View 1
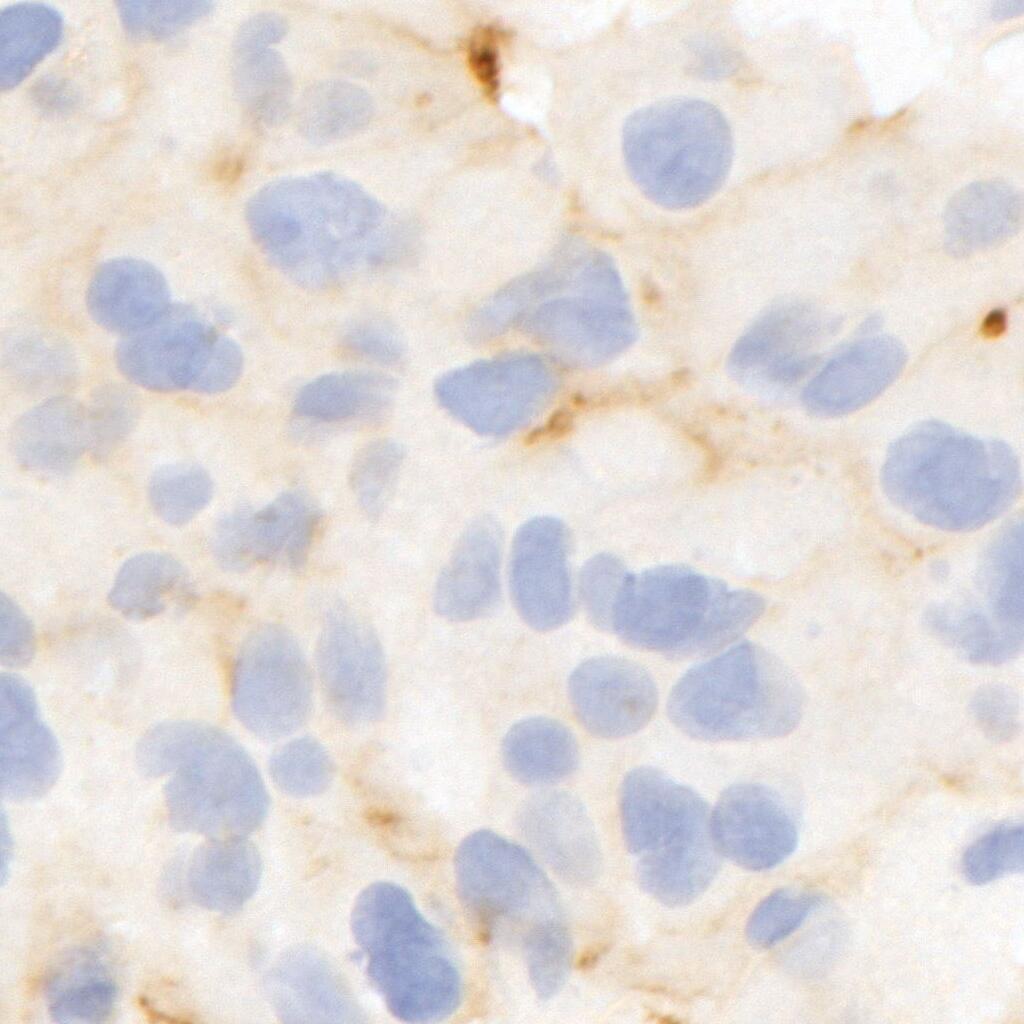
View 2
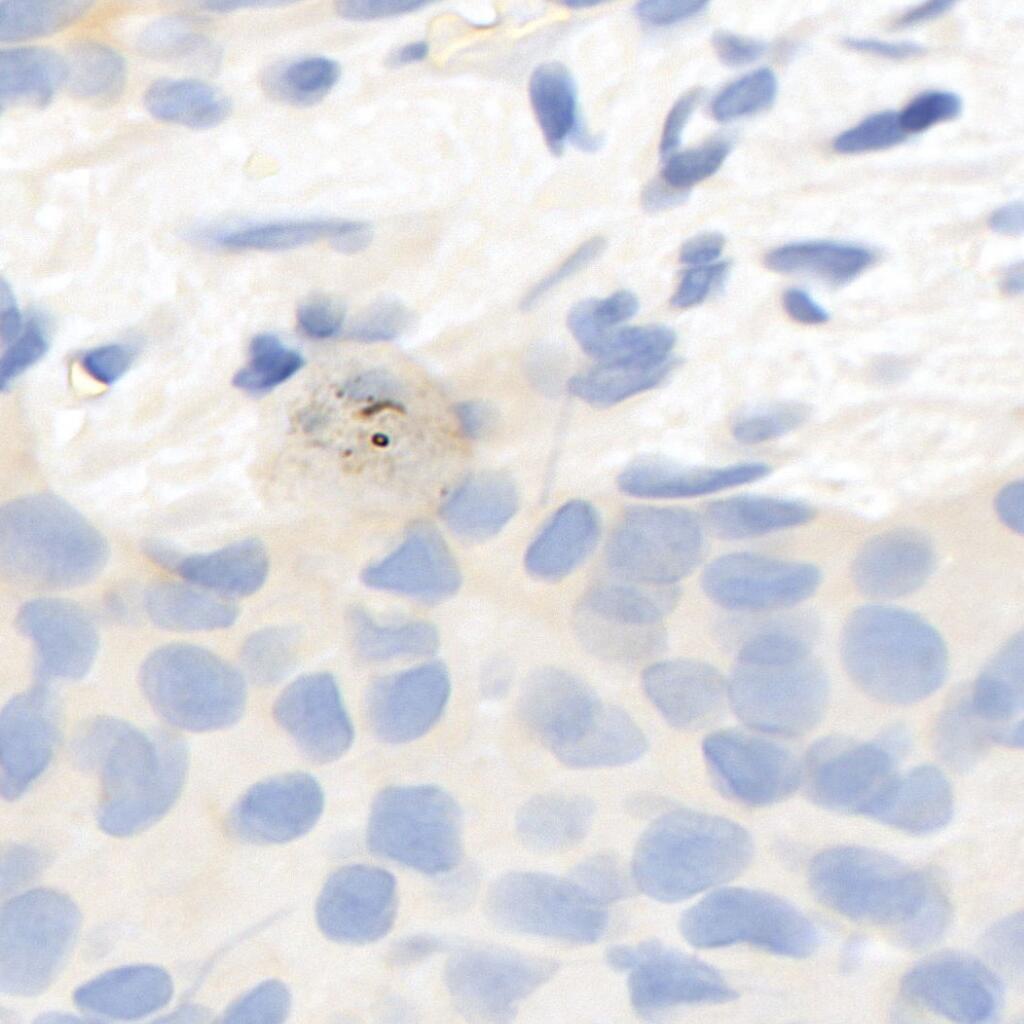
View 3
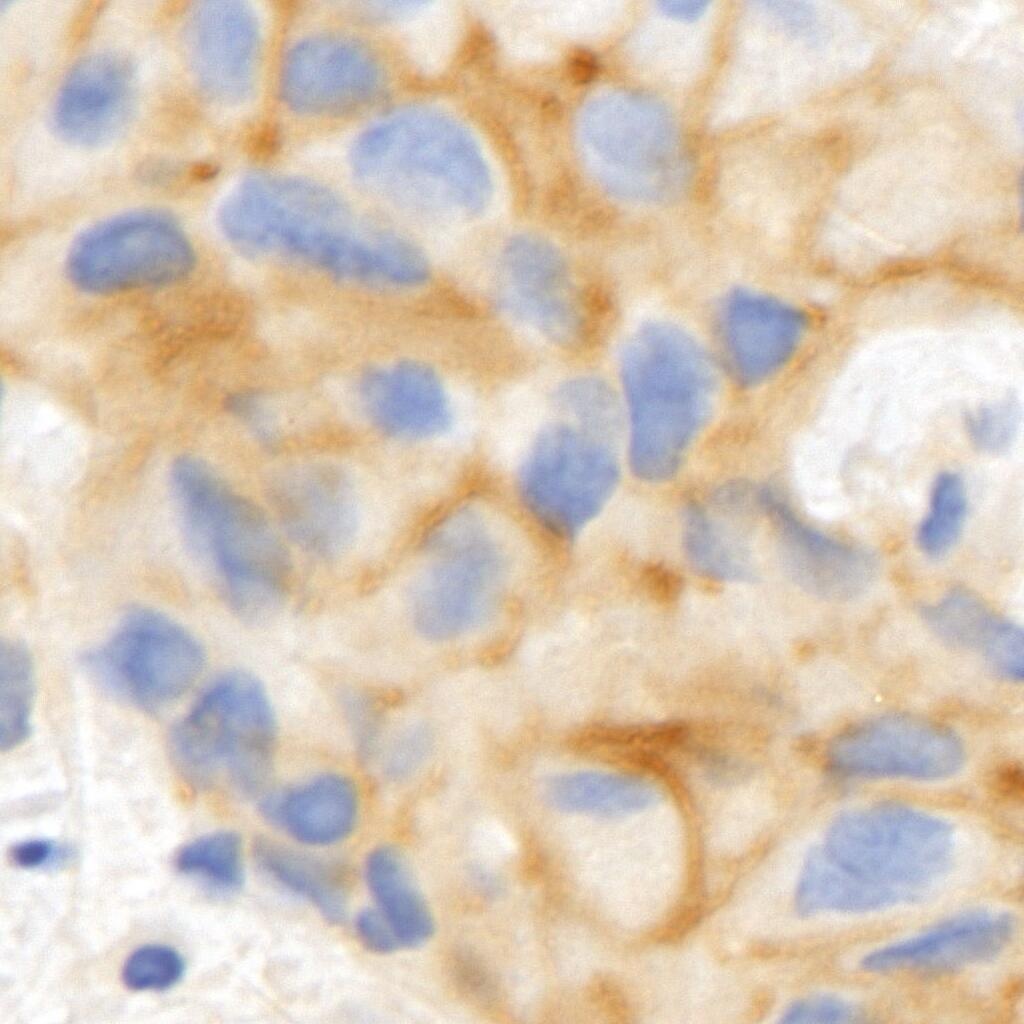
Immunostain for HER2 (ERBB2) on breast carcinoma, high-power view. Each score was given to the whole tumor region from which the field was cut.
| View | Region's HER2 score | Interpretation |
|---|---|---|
| 1 | 1+ | negative |
| 2 | 0 | negative |
| 3 | 2+ | equivocal |